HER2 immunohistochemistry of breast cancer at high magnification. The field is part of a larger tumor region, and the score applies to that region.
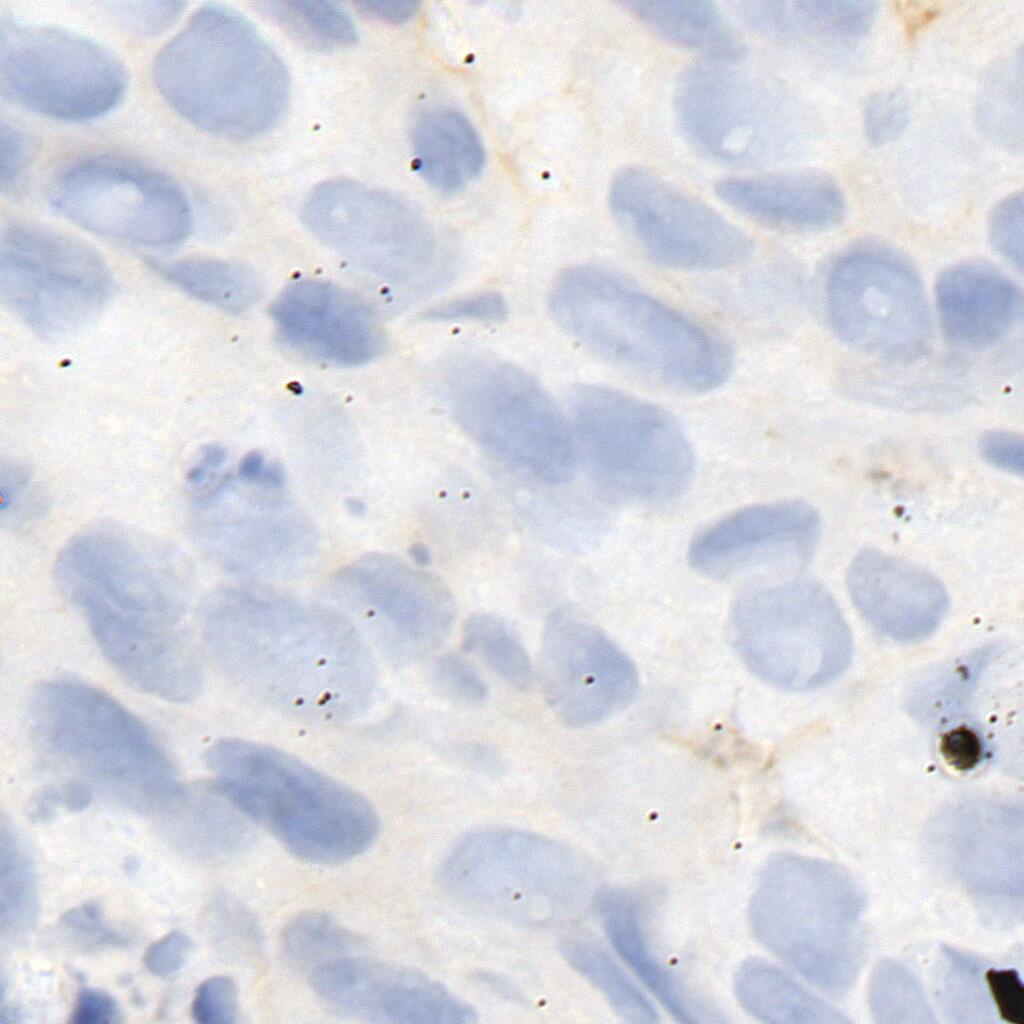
{"region_her2_ihc_score": "0", "interpretation": "negative"}